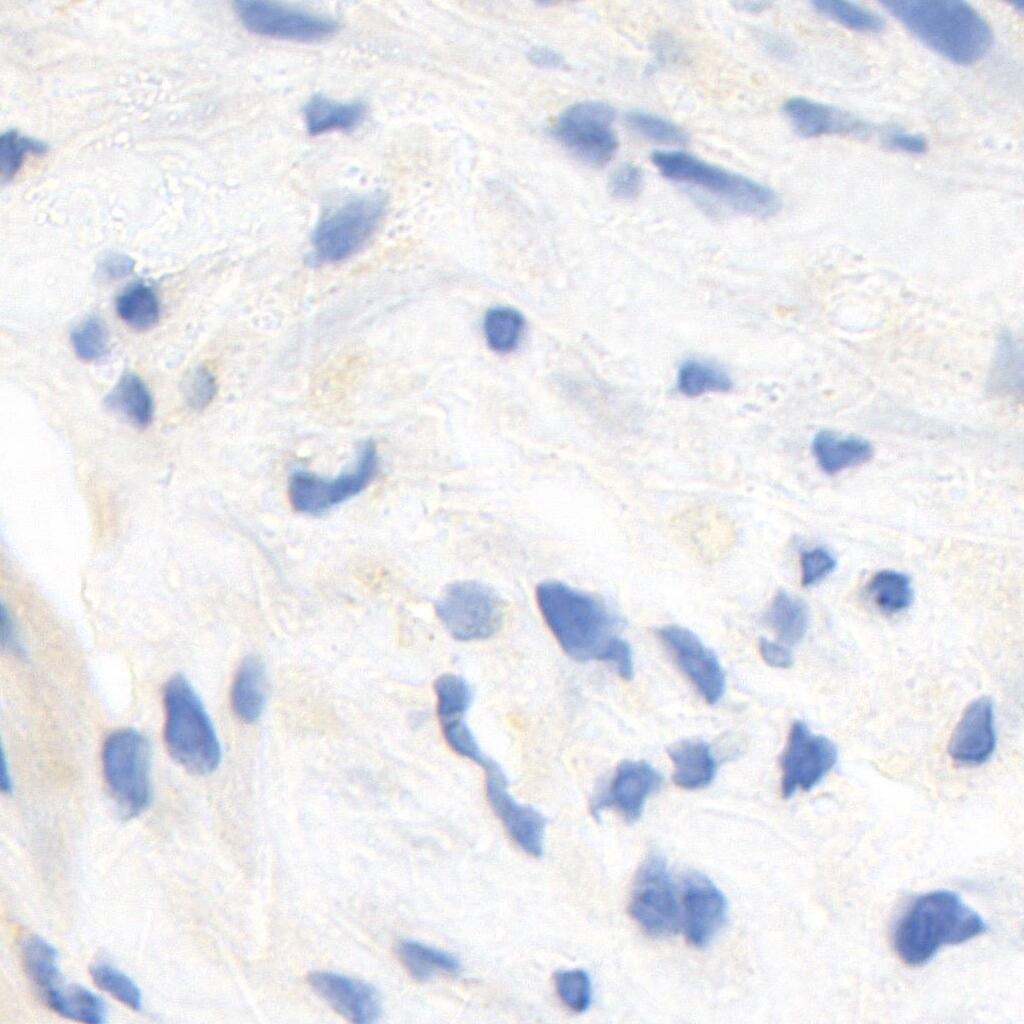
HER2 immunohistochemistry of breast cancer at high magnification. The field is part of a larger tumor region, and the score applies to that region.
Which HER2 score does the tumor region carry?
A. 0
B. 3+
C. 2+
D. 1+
A. 0